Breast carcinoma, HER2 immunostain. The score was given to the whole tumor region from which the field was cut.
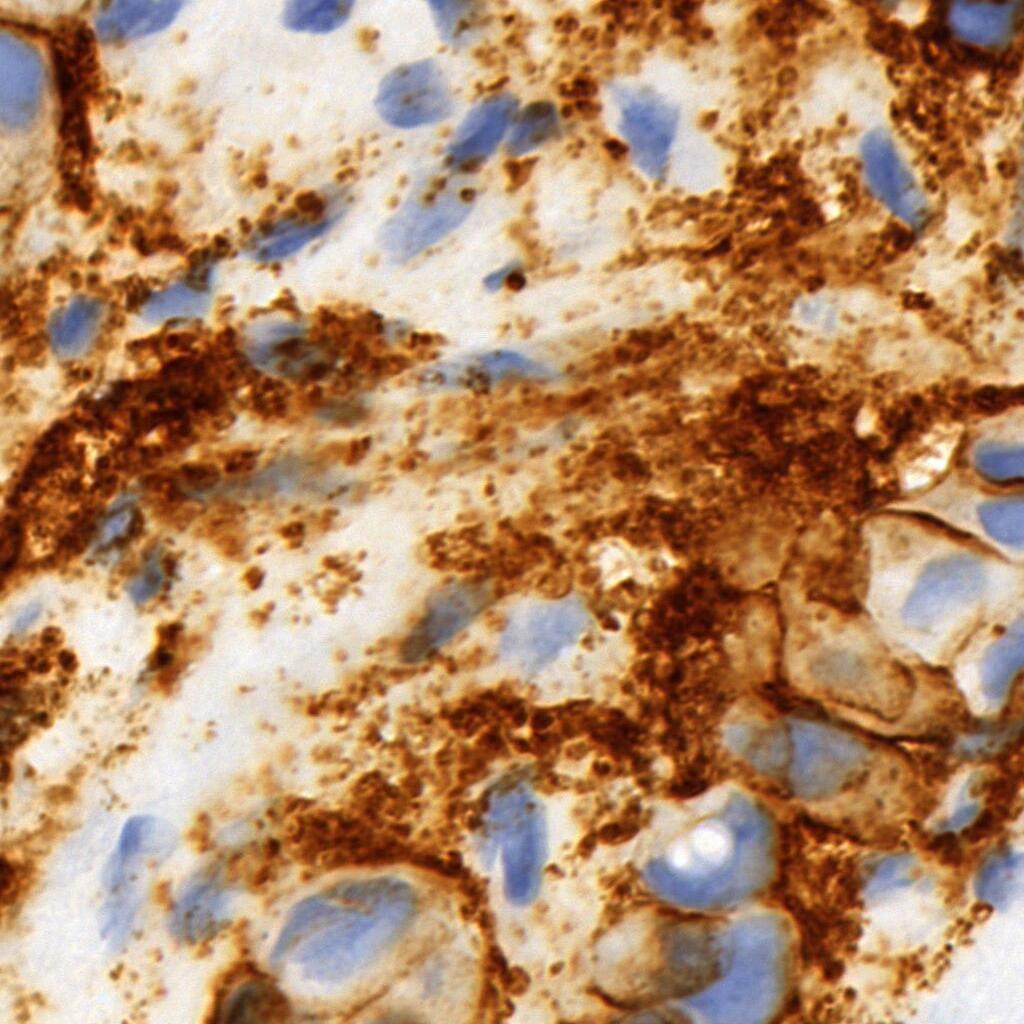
The region scores 3+, which is positive. A patient's HER2 score is read over the whole tumor, not one field.